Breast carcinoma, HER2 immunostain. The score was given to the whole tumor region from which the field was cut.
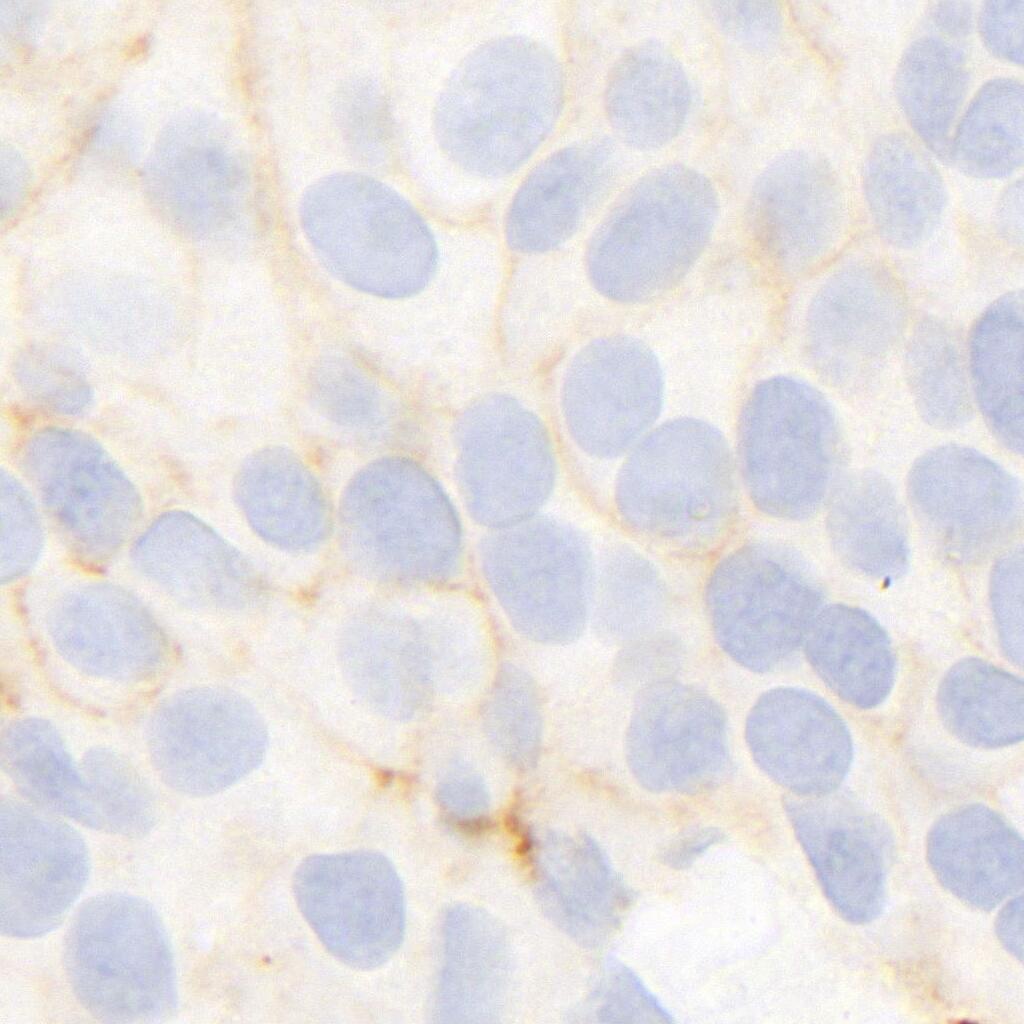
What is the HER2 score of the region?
HER2 score of the region: 1+ (negative).